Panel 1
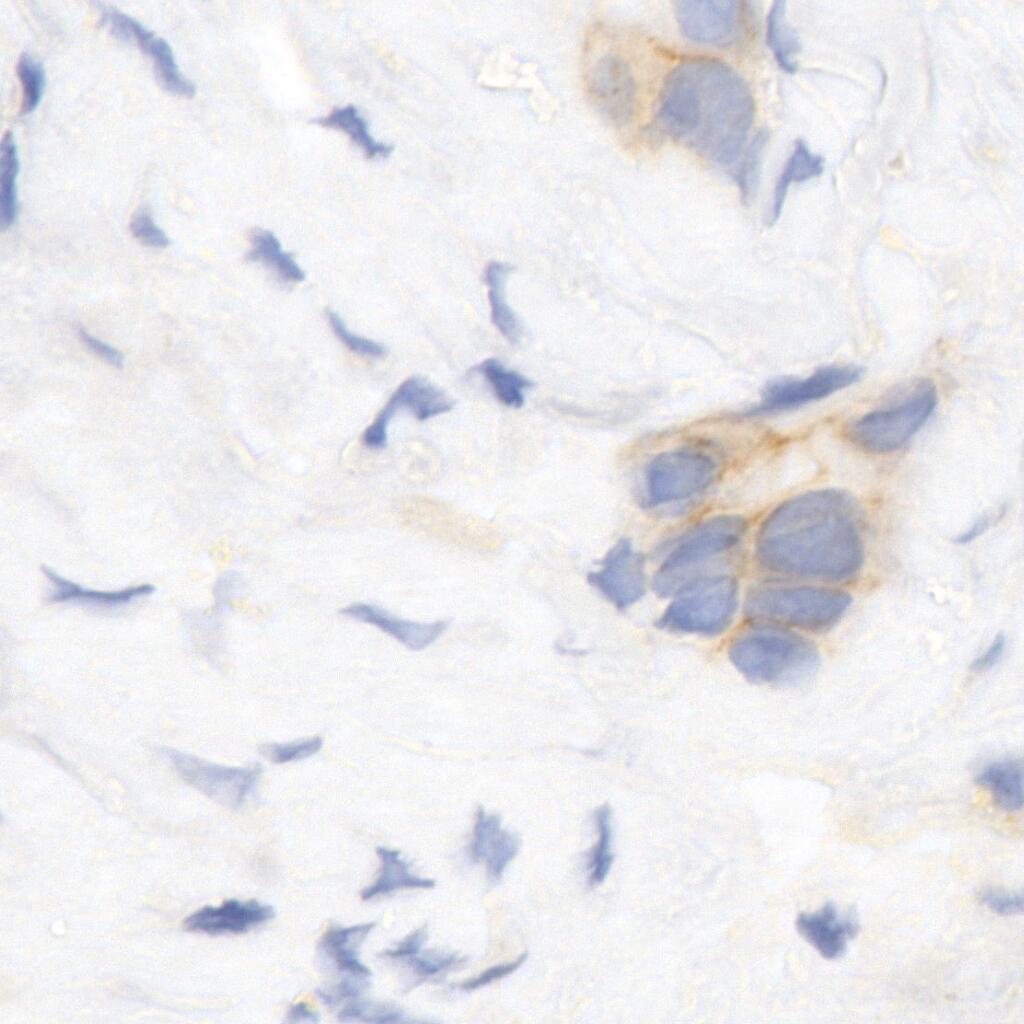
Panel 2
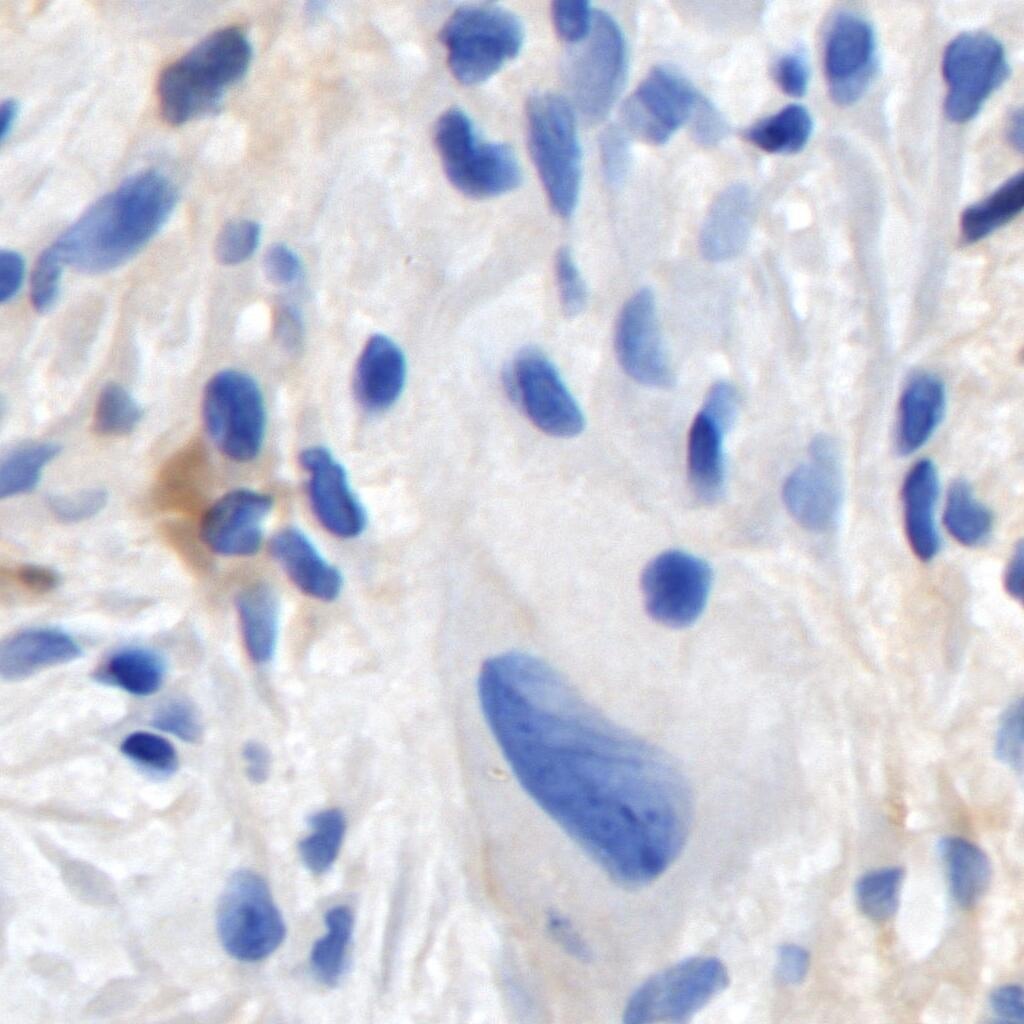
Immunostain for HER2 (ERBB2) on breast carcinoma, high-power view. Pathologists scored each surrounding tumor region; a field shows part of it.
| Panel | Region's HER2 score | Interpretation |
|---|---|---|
| 1 | 1+ | negative |
| 2 | 0 | negative |